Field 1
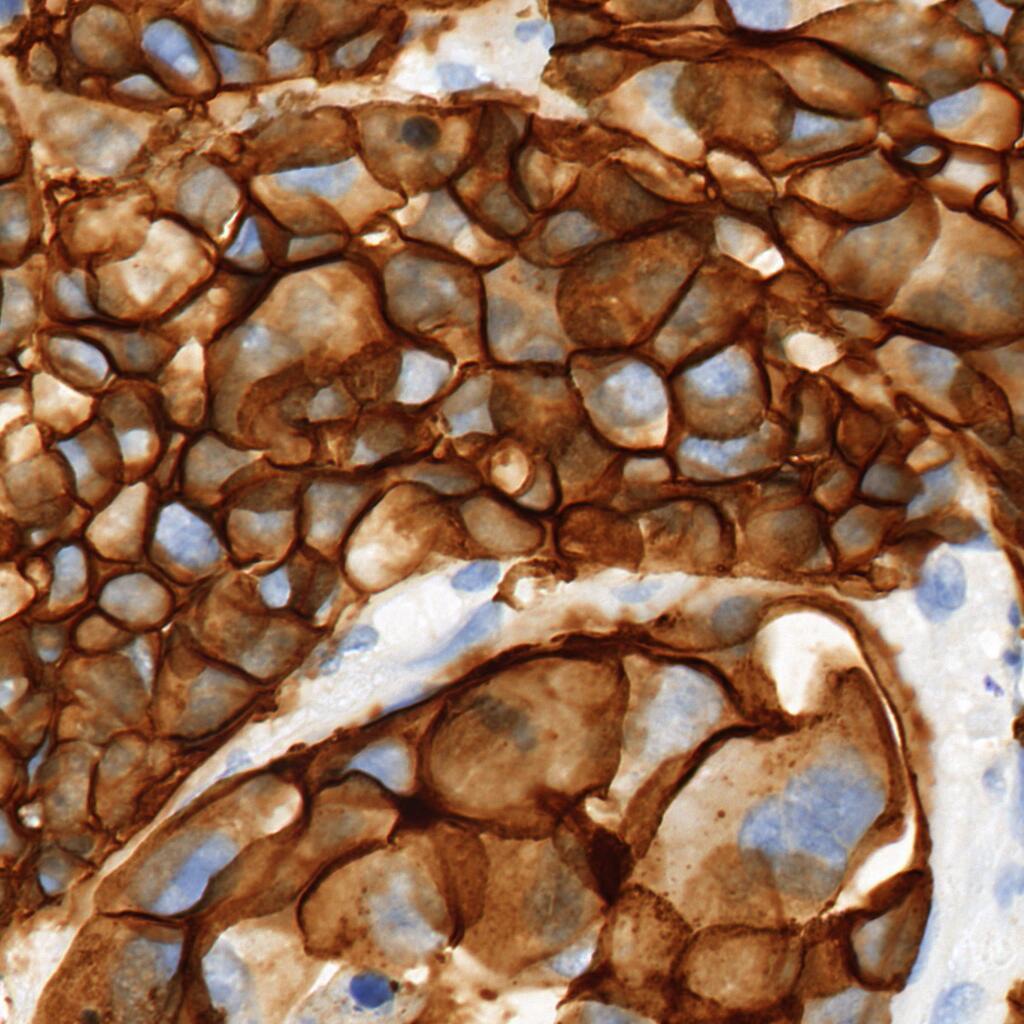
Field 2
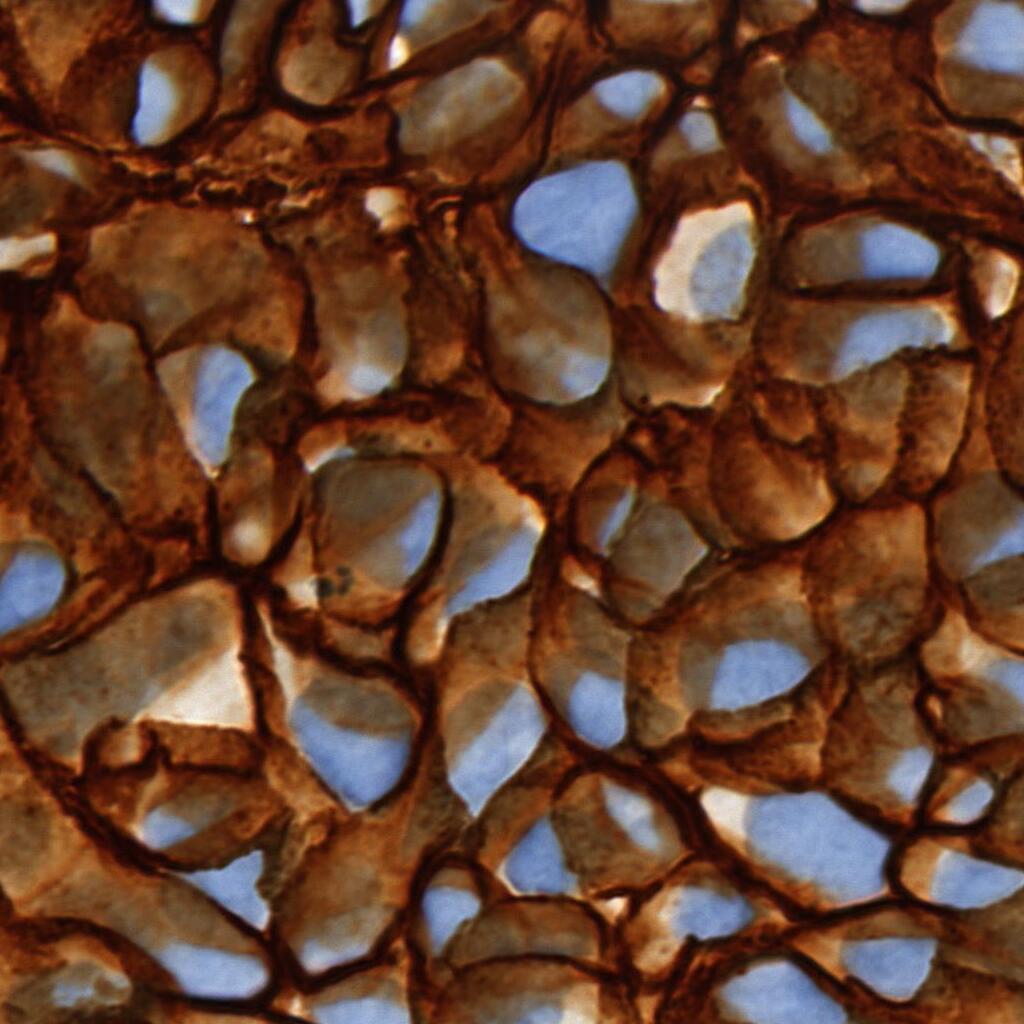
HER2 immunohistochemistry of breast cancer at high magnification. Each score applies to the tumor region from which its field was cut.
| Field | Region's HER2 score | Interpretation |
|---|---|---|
| 1 | 3+ | positive |
| 2 | 3+ | positive |